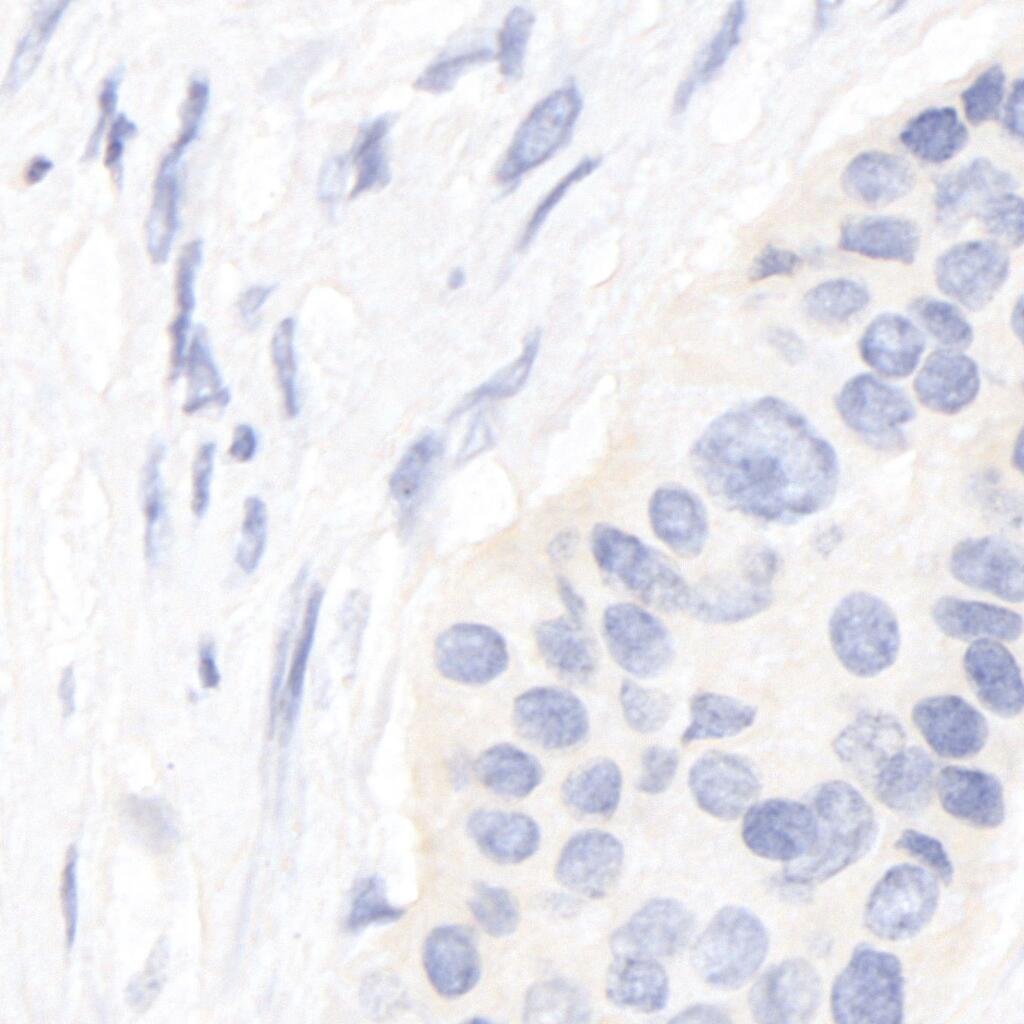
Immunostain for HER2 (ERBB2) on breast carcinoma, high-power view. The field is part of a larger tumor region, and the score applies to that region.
{"region_her2_score": "0", "interpretation": "negative"}